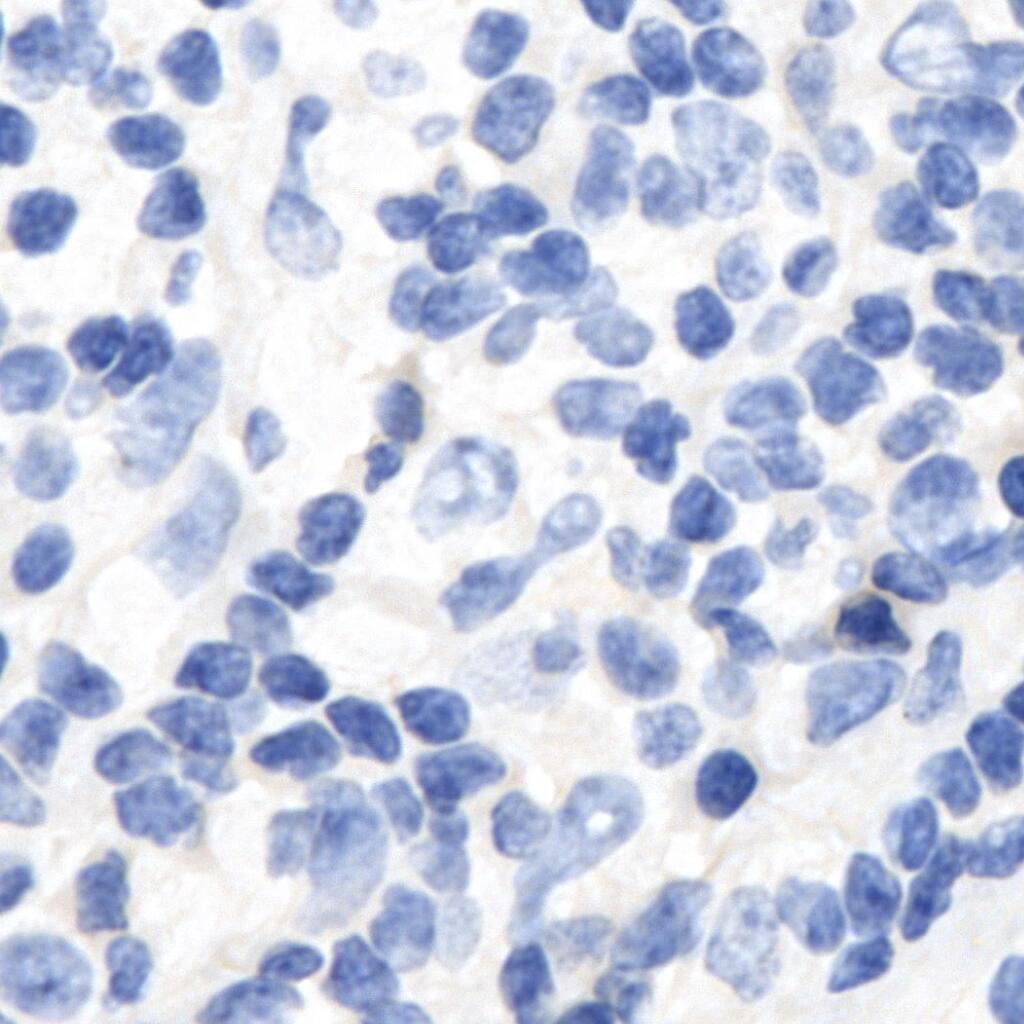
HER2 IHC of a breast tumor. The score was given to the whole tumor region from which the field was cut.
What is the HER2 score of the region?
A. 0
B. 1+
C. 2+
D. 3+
A. 0